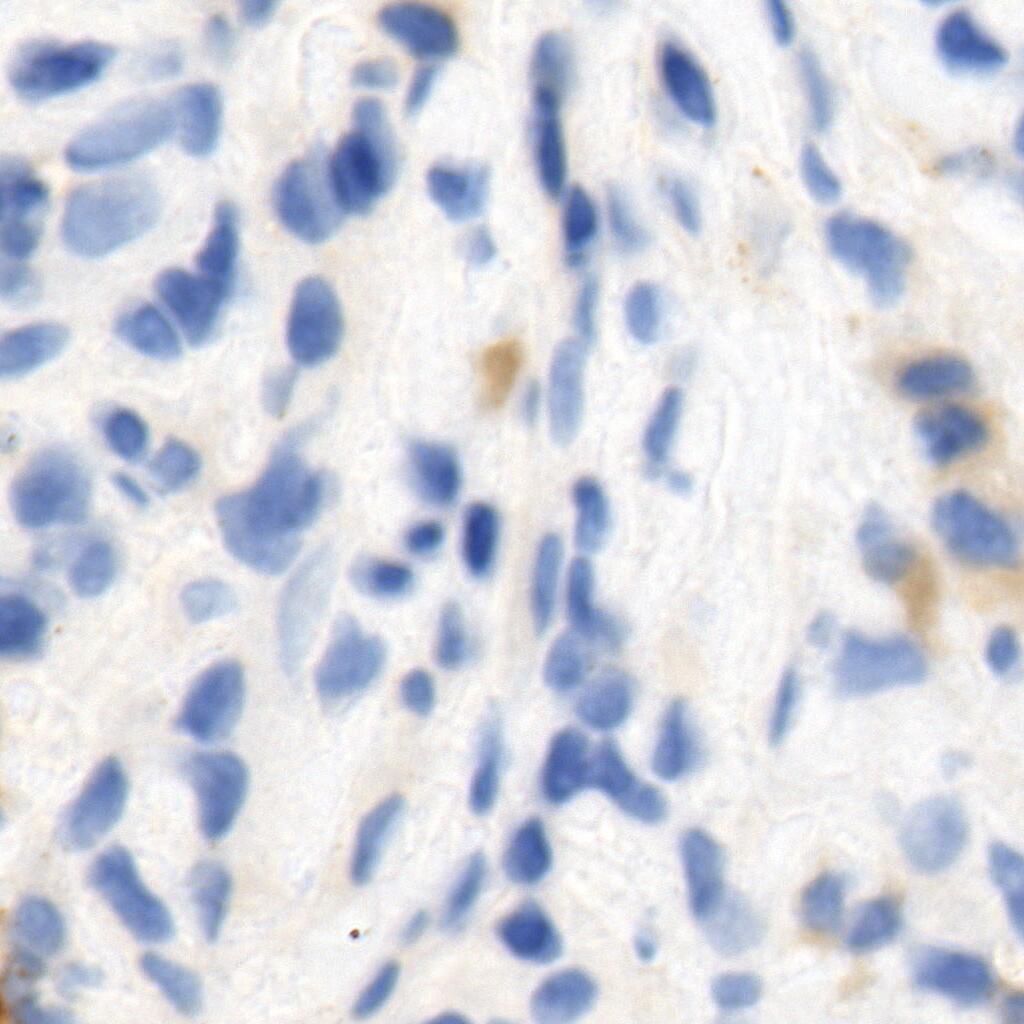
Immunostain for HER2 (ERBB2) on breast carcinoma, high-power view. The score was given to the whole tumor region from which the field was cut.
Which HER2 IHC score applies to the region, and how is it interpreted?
IHC score of the tumor region: 0 (negative).